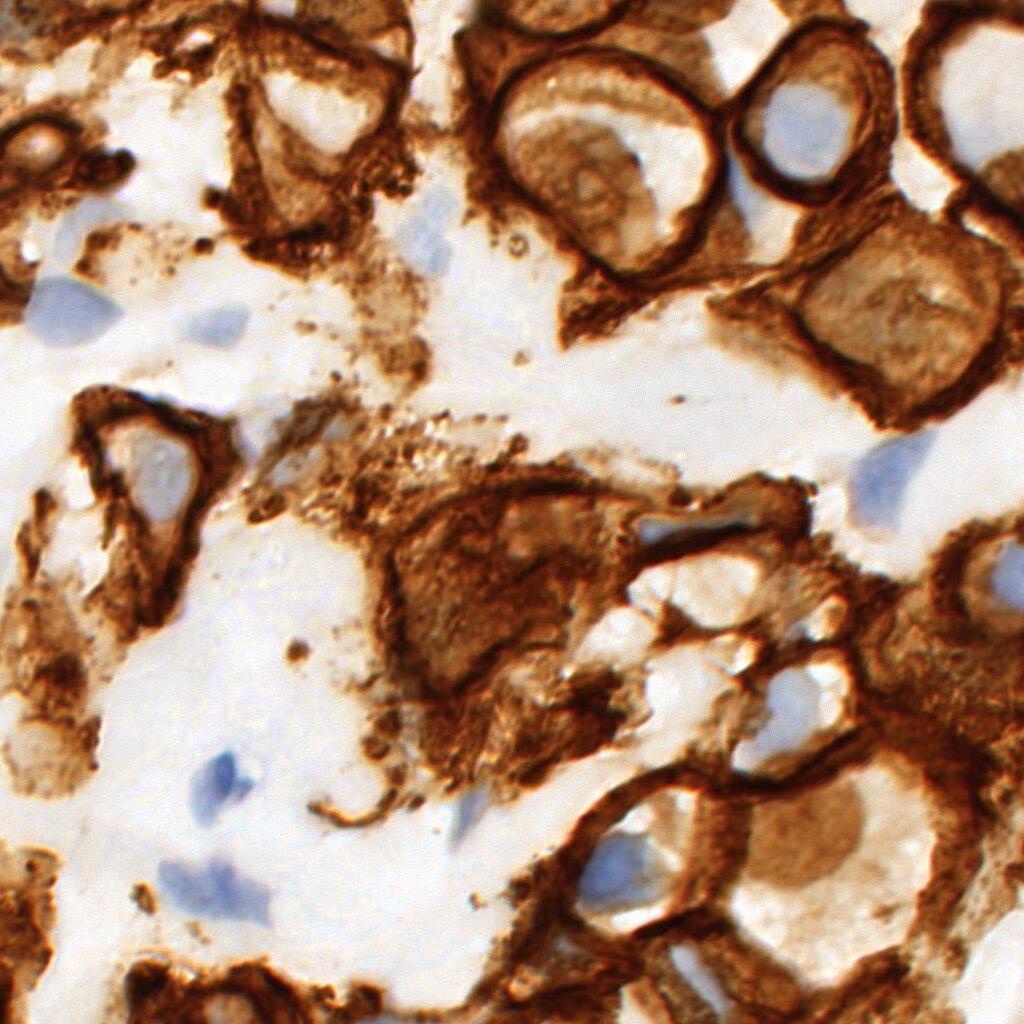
HER2 IHC of a breast tumor.
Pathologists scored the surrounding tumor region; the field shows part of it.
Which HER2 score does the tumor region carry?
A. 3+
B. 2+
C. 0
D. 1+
A. 3+